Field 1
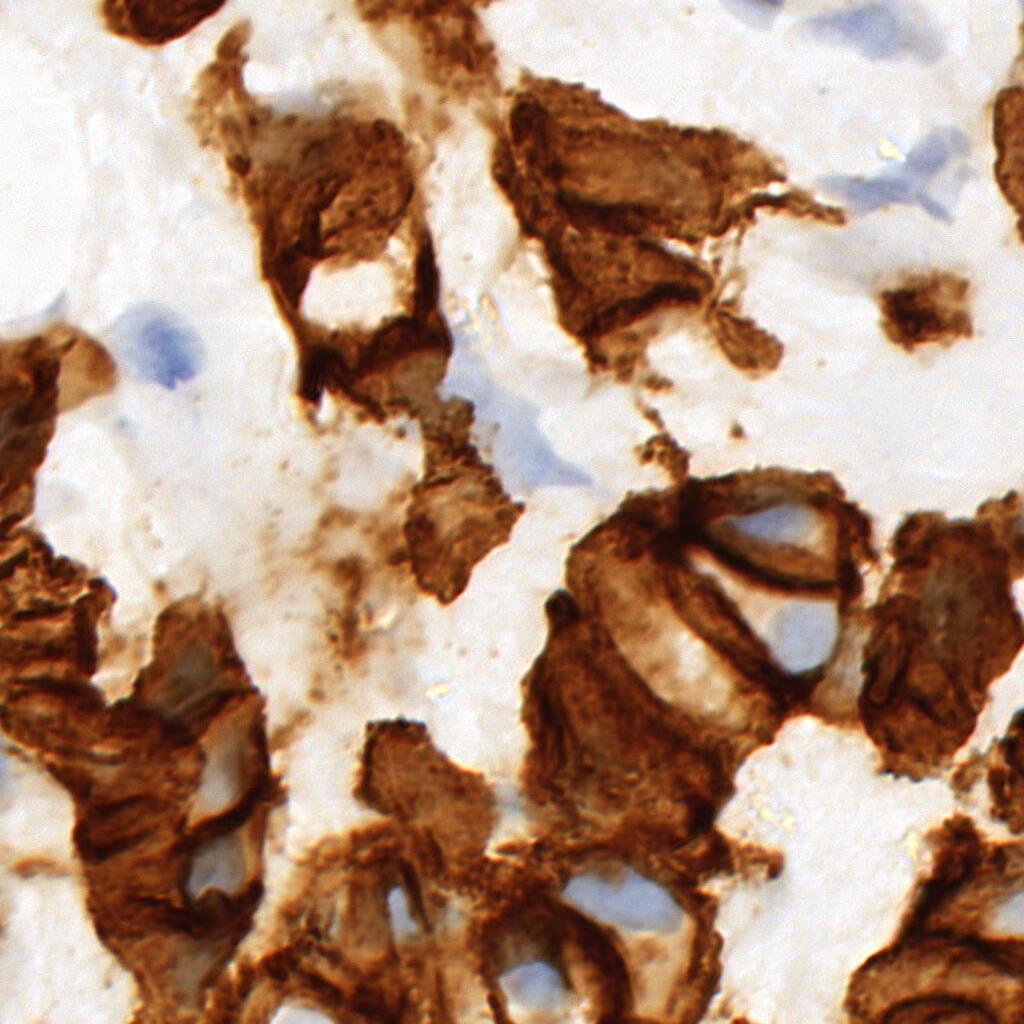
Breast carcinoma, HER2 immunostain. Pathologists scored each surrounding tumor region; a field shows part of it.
HER2 score of the region: 3+
Interpretation: positive
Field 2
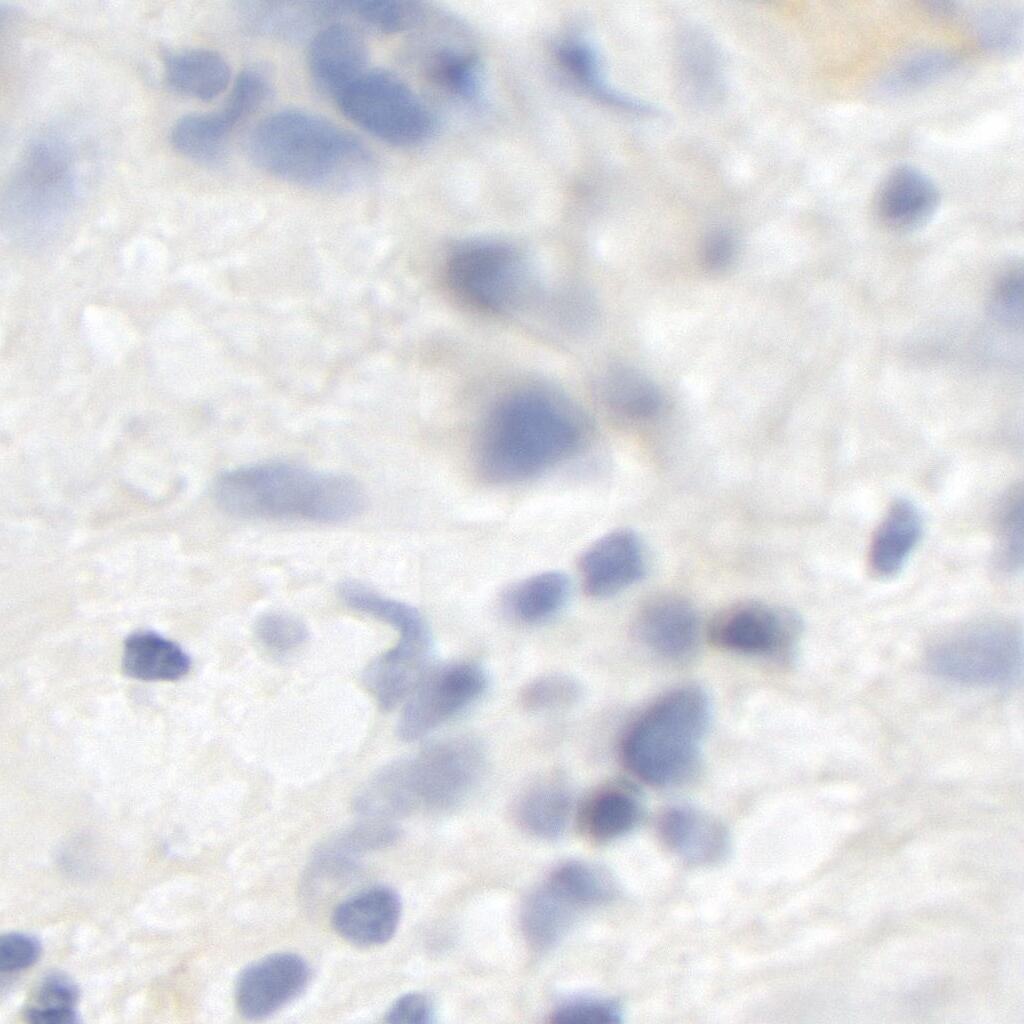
Region's HER2 IHC score: 1+
Interpretation: negative
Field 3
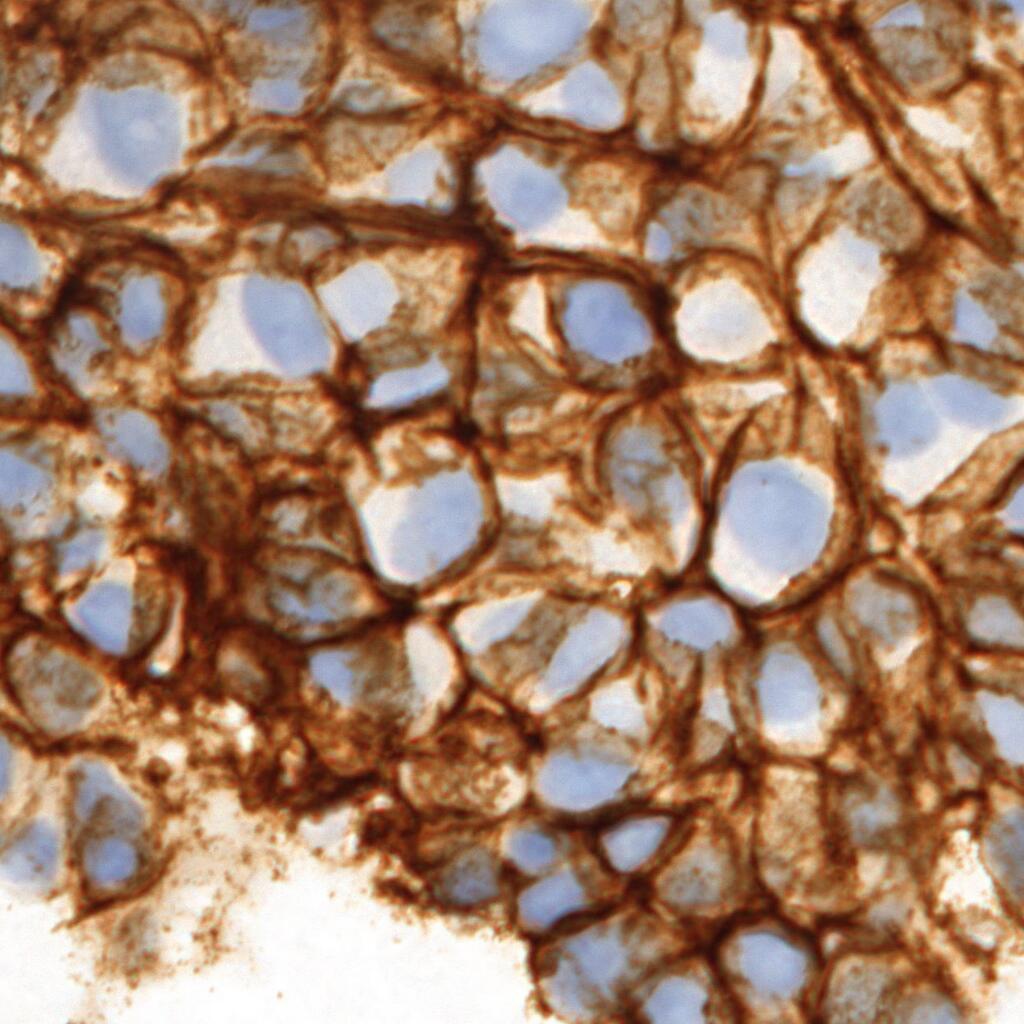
Region's HER2 IHC score: 3+
Interpretation: positive